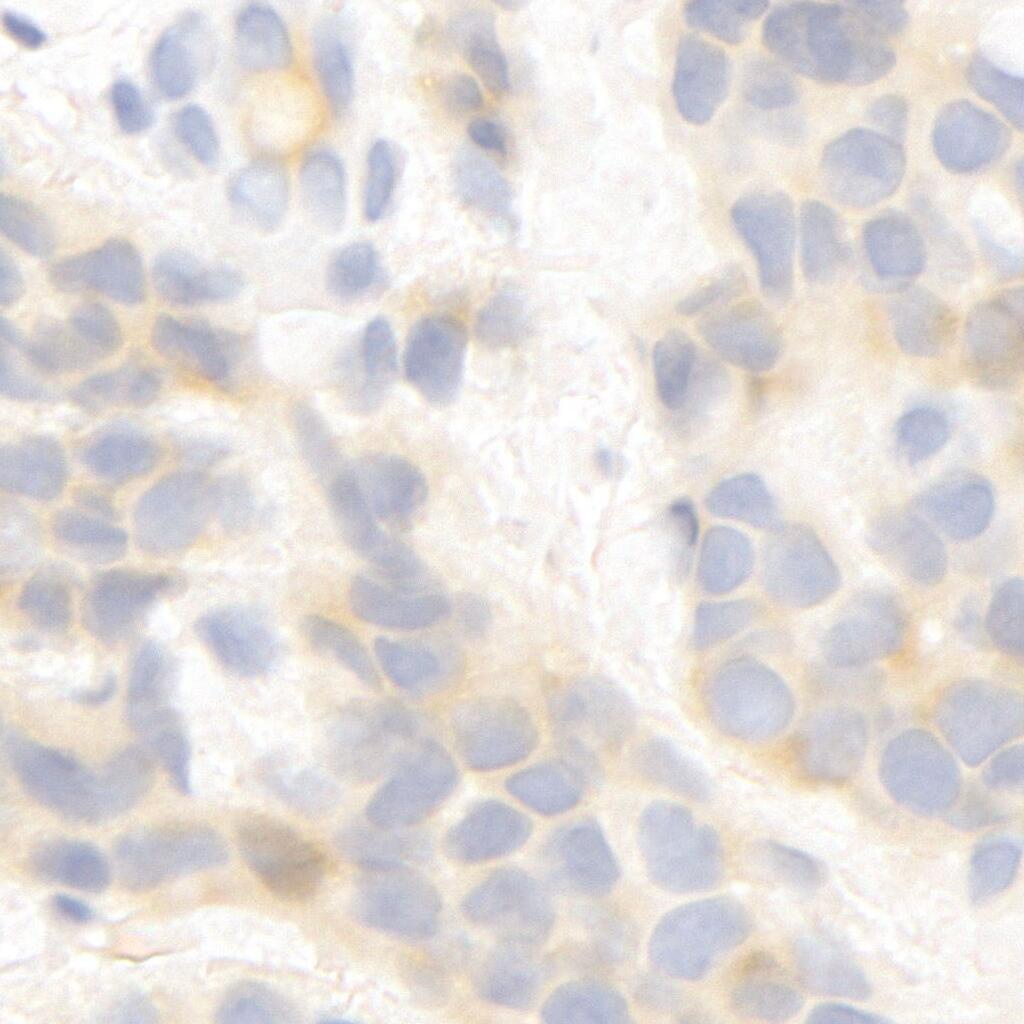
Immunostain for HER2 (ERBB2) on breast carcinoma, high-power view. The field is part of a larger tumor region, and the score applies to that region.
Region's HER2 IHC score: 0
Interpretation: negative